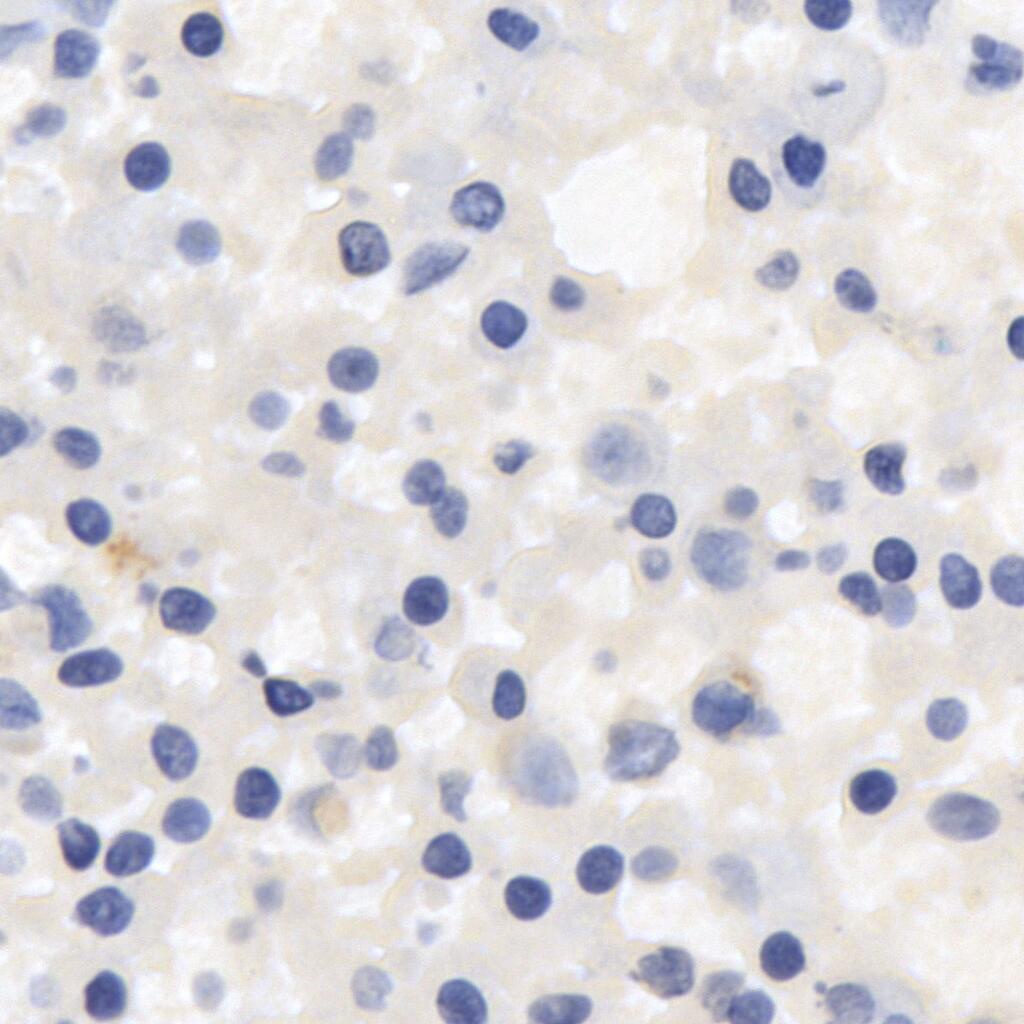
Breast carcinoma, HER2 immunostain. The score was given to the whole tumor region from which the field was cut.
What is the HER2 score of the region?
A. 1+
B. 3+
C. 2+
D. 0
D. 0